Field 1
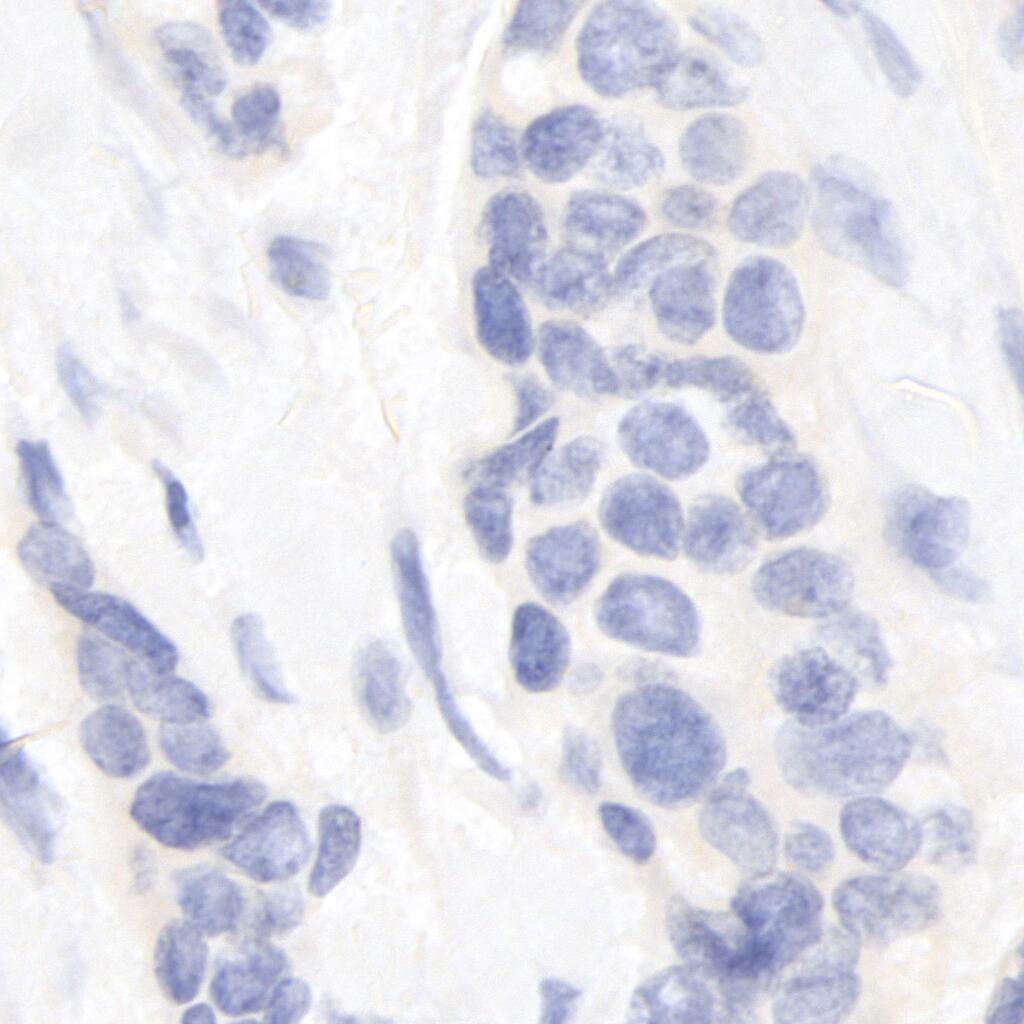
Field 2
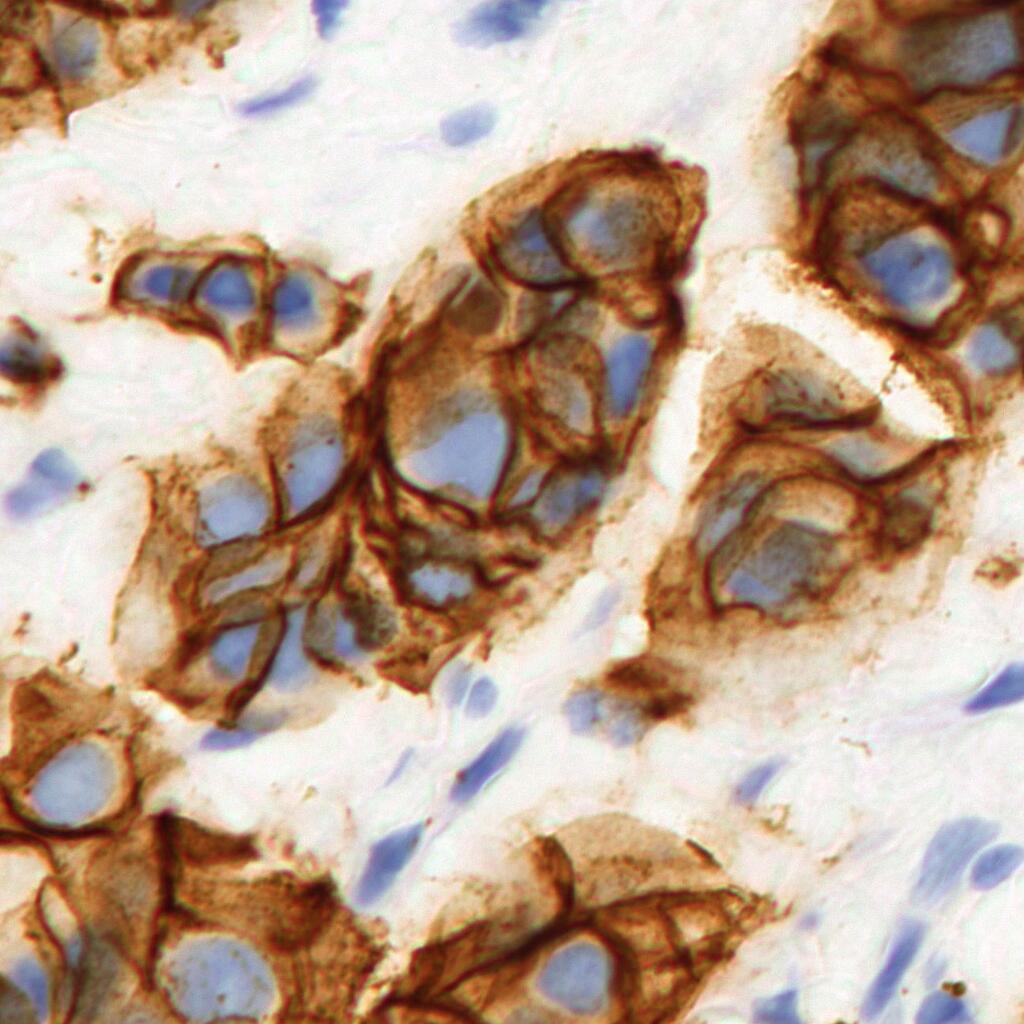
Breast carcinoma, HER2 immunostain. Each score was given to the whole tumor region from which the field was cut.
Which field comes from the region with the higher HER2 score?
The region of Field 2 (3+) scores higher than the region of Field 1 (0).
Field 1: negative.
Field 2: positive.